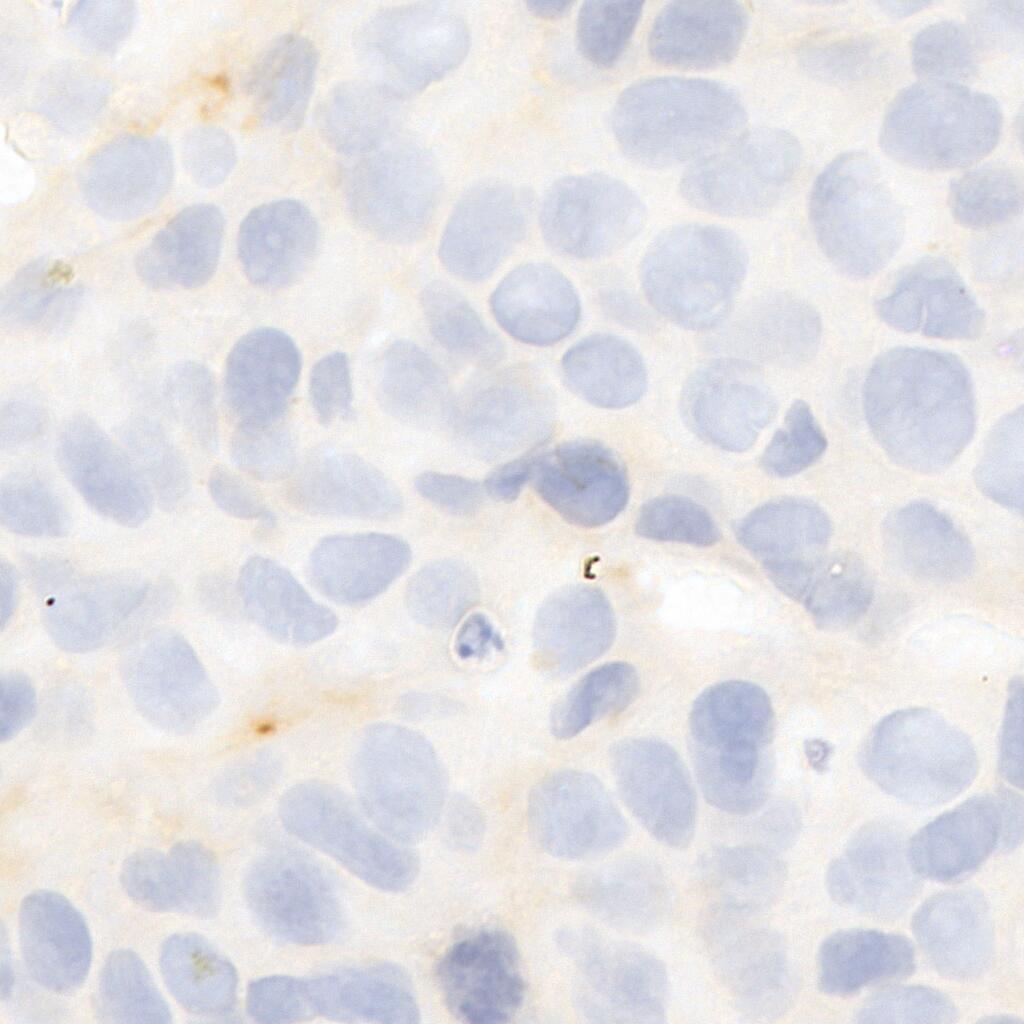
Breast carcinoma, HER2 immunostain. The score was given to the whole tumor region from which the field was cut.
{"region_her2_ihc_score": "0", "interpretation": "negative"}